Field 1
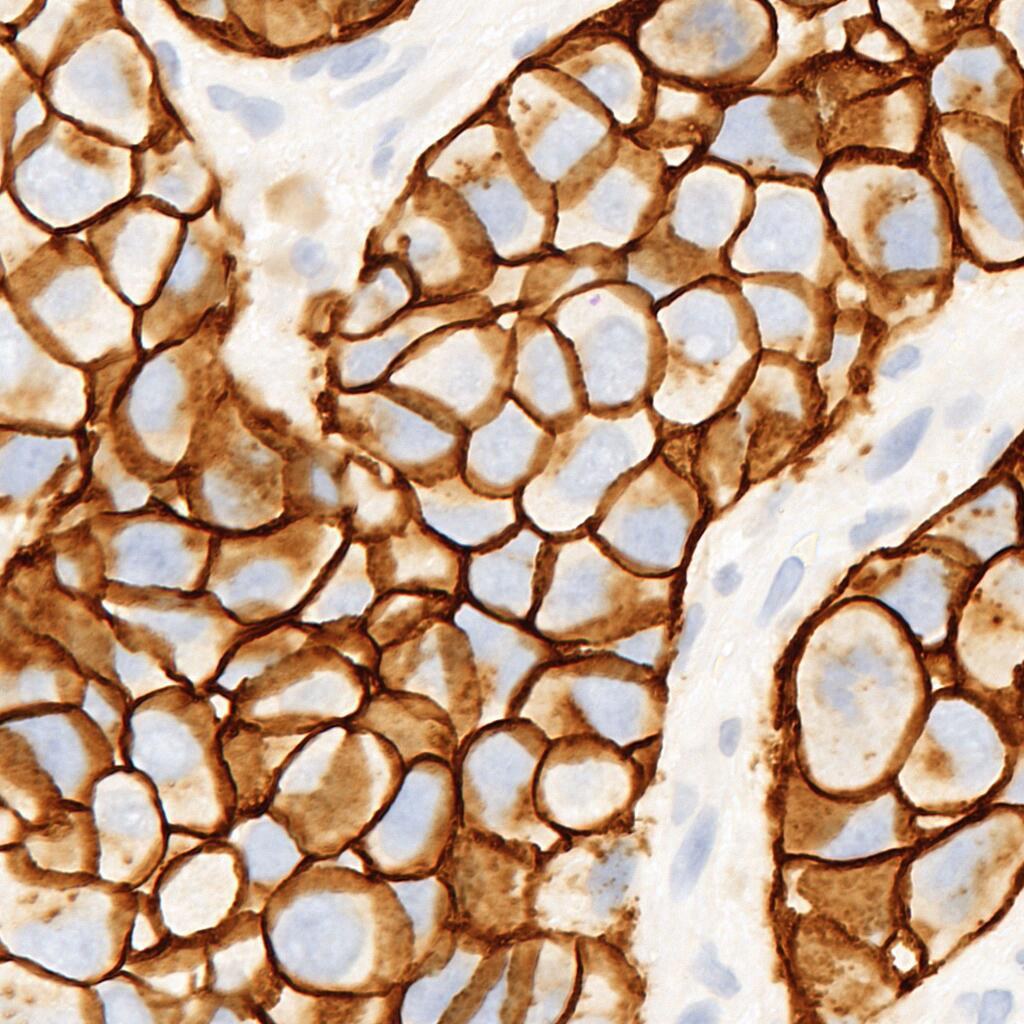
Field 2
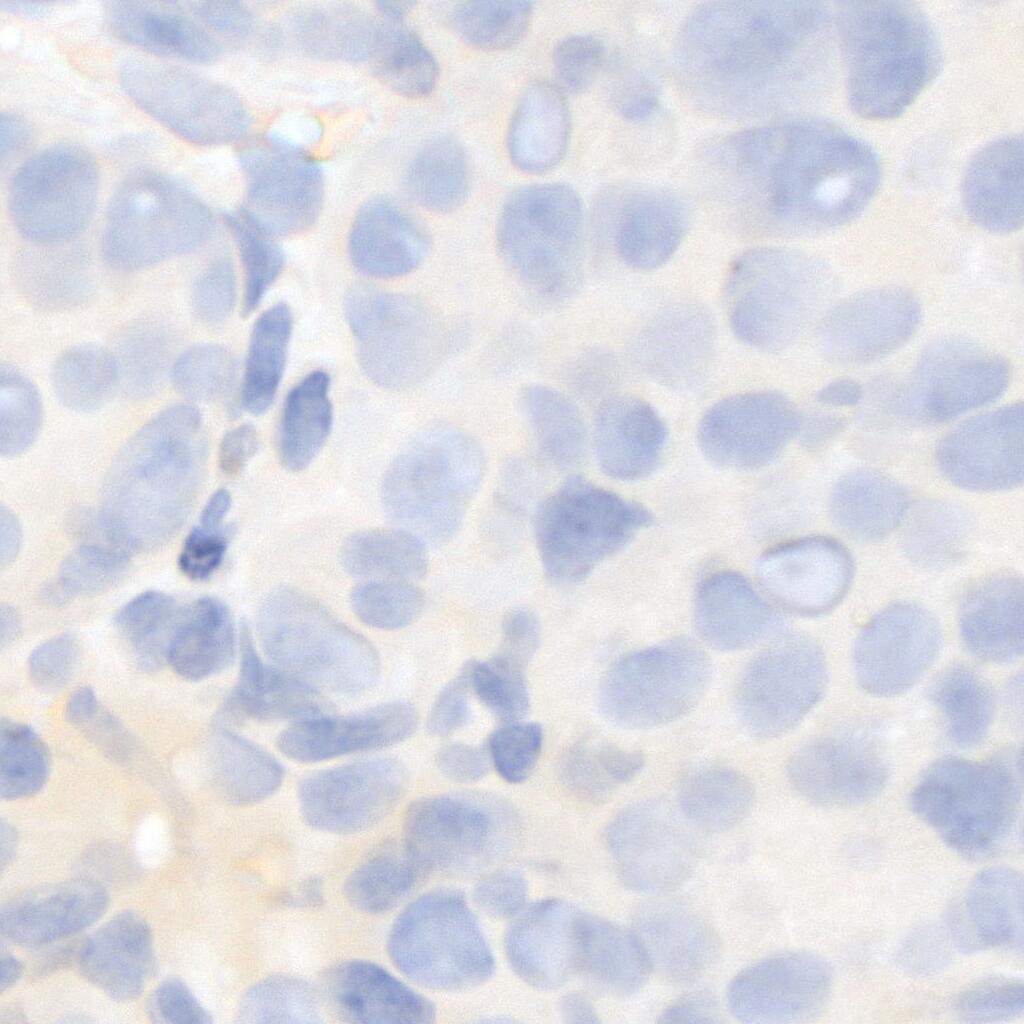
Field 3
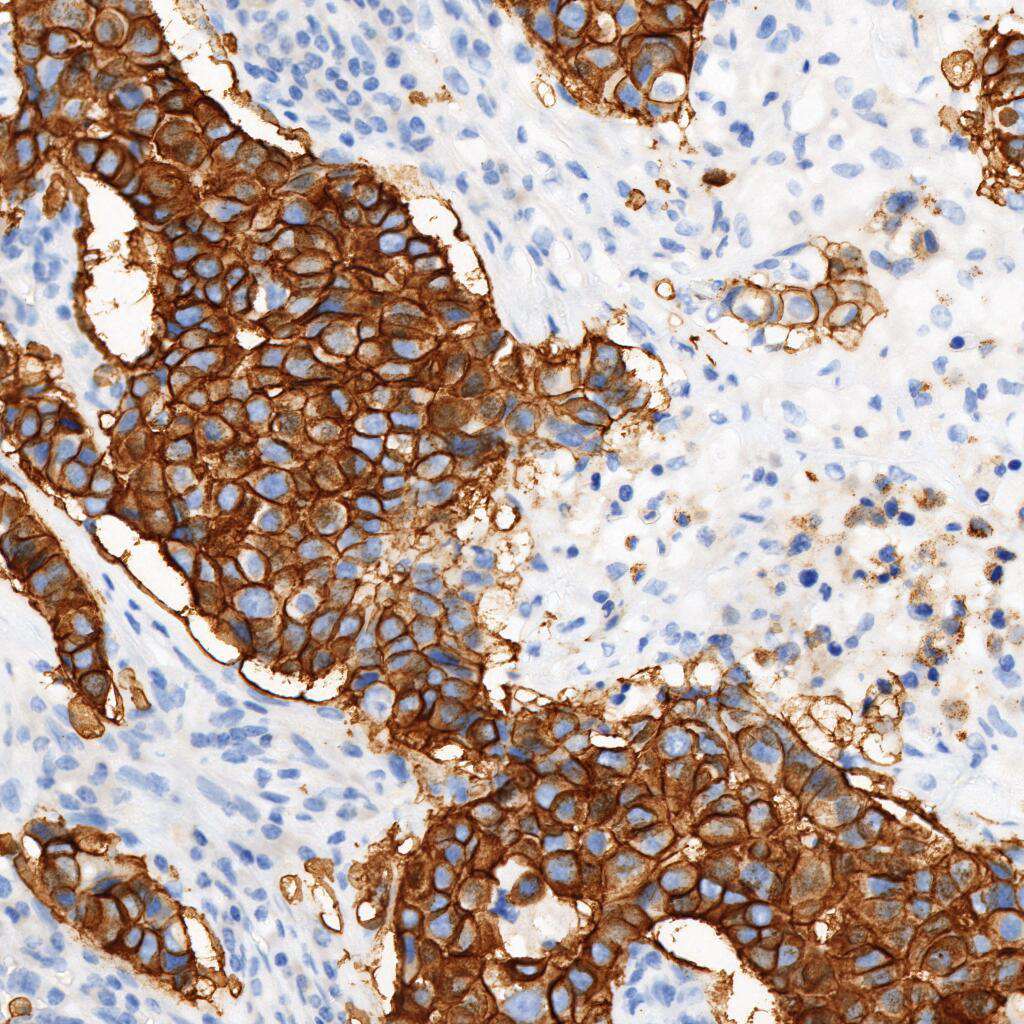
Breast cancer tissue stained for HER2.
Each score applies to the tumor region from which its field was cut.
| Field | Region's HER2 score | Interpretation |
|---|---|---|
| 1 | 3+ | positive |
| 2 | 0 | negative |
| 3 | 3+ | positive |